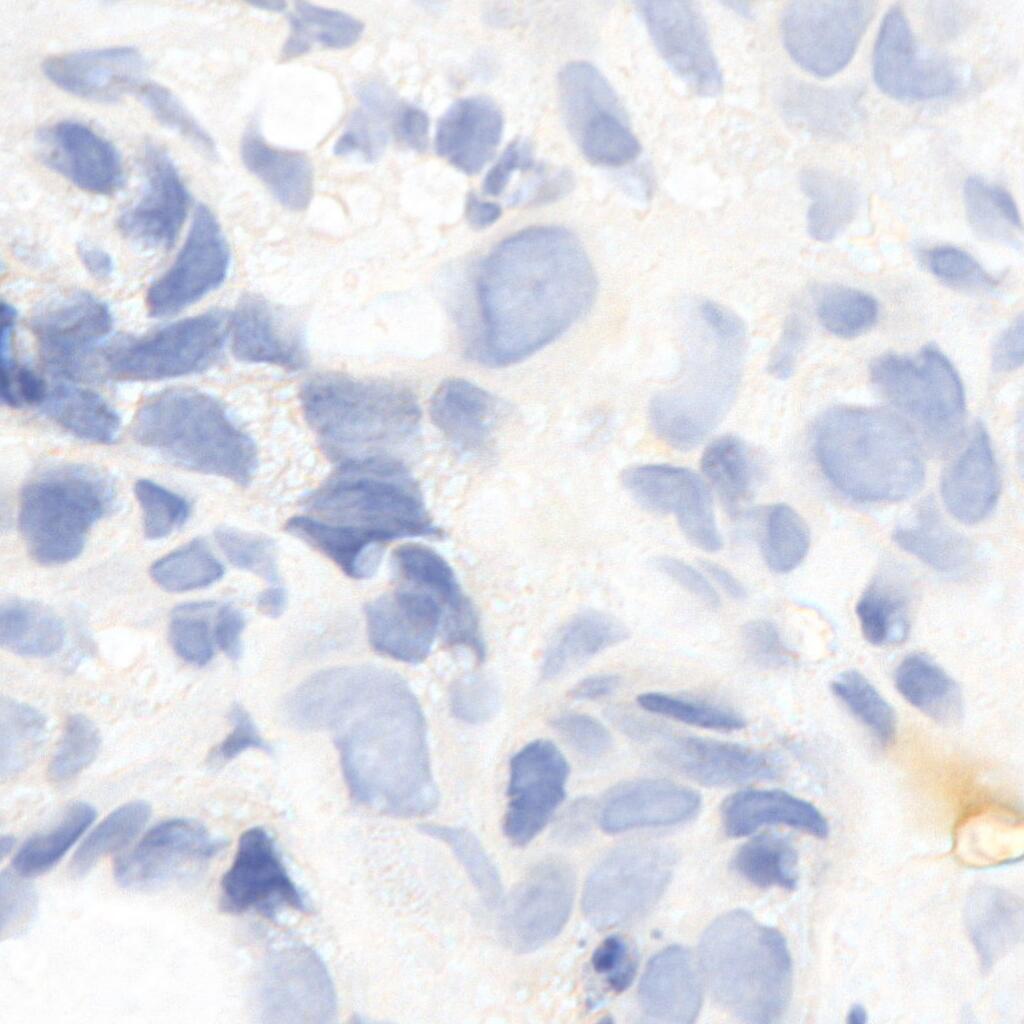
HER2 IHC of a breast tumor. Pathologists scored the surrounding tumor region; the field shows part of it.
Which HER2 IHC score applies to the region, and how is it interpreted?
Region's HER2 IHC score: 0 (negative).